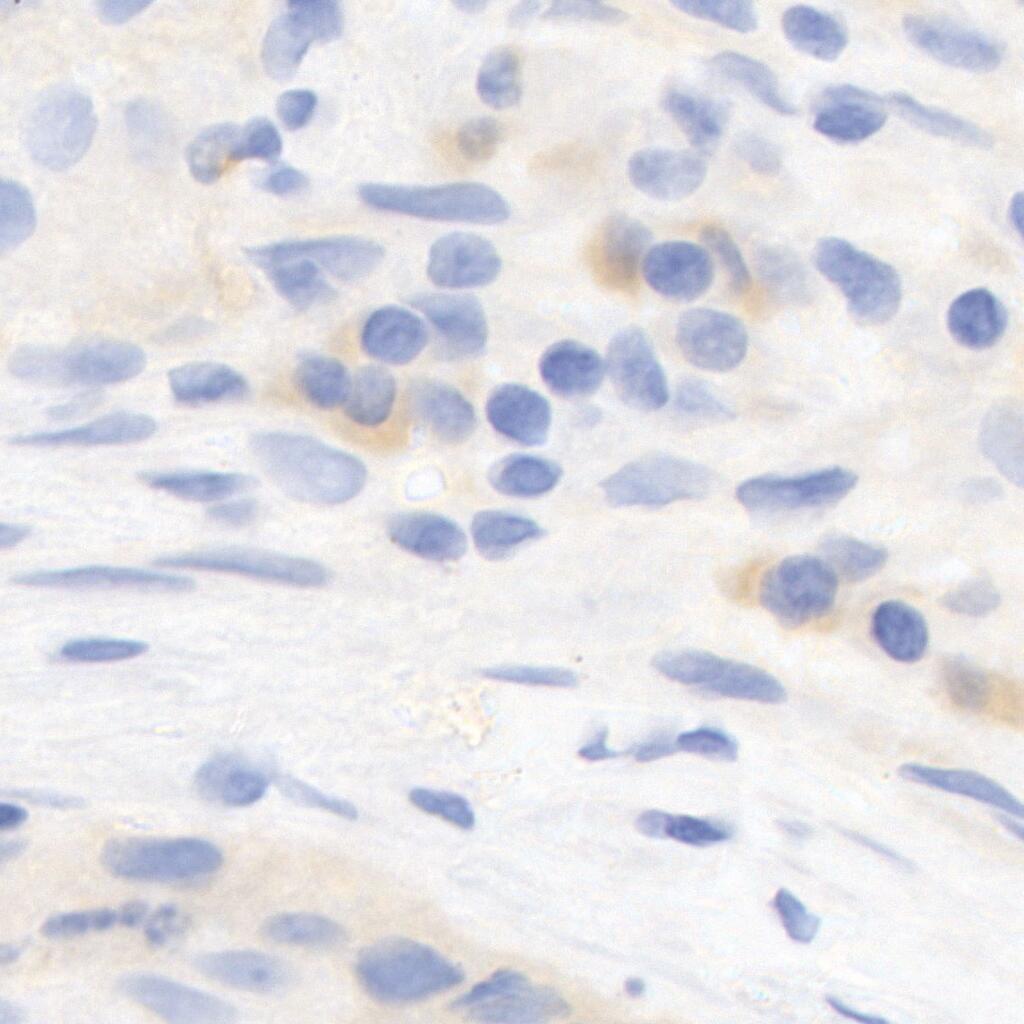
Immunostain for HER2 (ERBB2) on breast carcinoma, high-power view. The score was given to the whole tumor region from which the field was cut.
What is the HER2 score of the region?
Region's HER2 IHC score: 0 (negative).